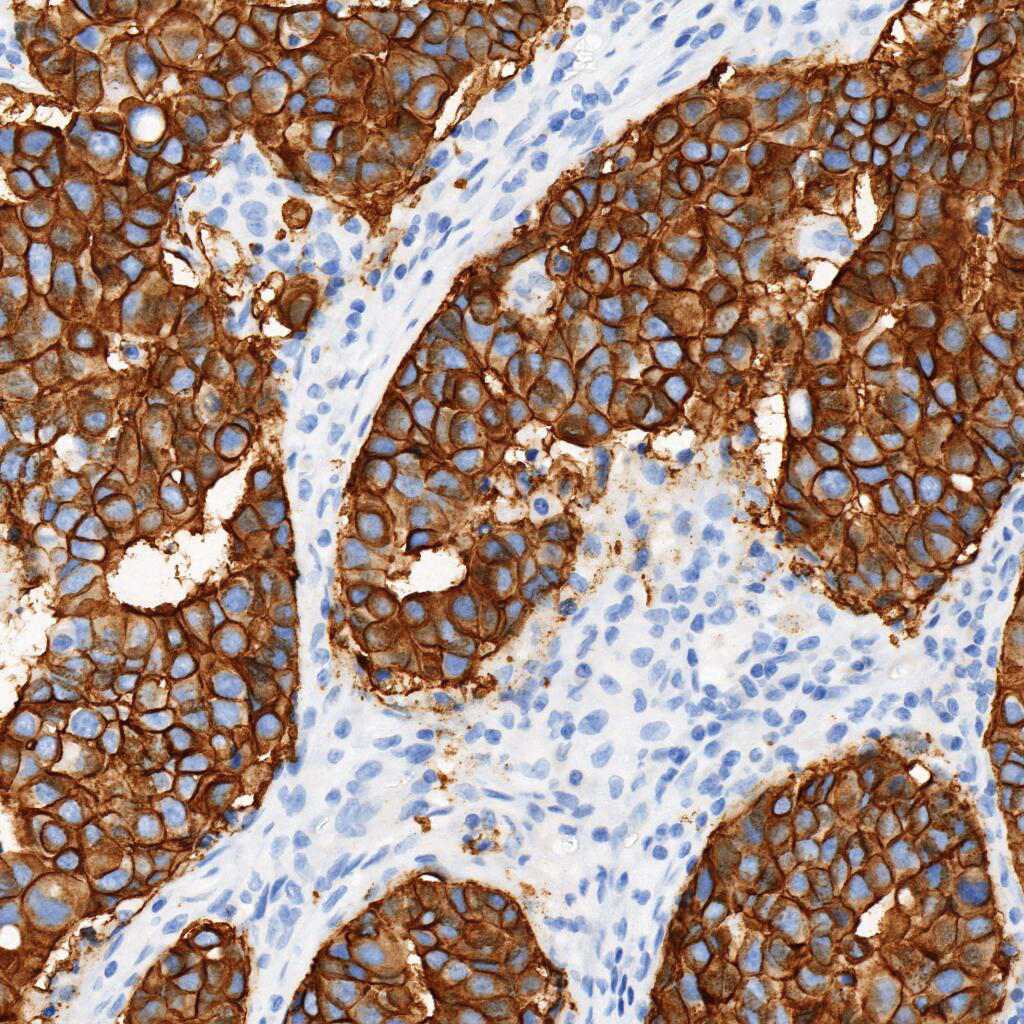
HER2 immunohistochemistry of breast cancer at high magnification.
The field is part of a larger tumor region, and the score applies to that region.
IHC score of the tumor region: 3+, positive. A patient's HER2 score is read over the whole tumor, not one field.